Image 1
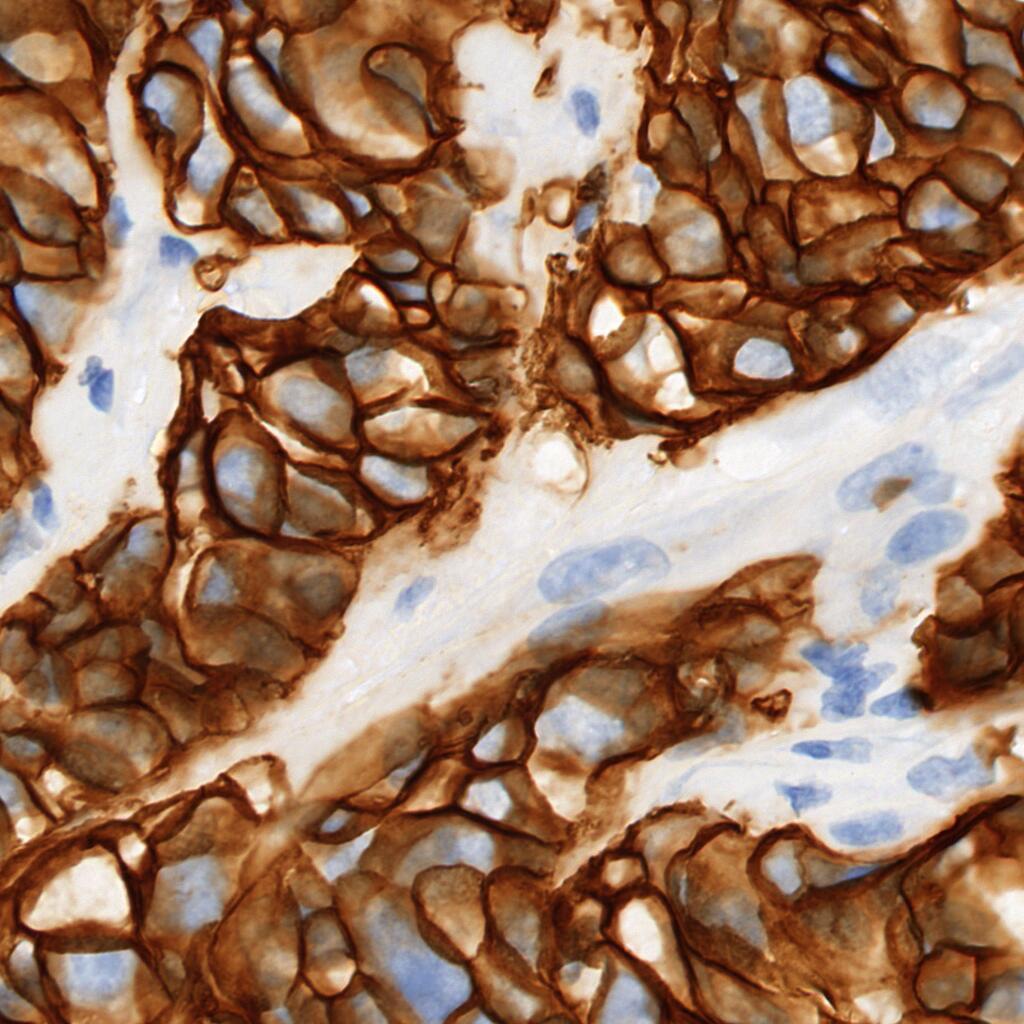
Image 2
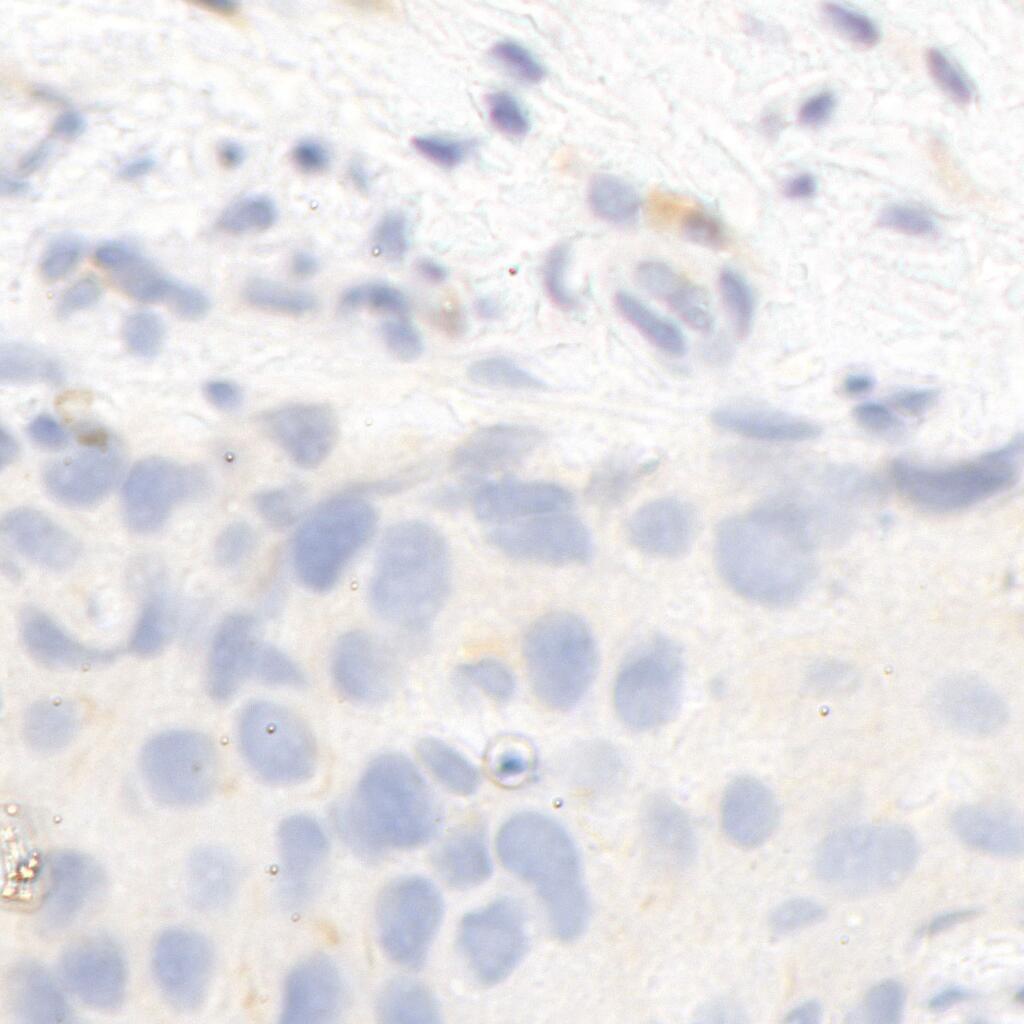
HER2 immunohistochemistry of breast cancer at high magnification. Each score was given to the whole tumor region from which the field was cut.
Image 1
The region scores 3+, a score defined as strong, complete circumferential membrane staining in more than 10% of tumor cells. The result is positive. A patient's HER2 score is read over the whole tumor, not one field.
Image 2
The region is negative for HER2 by immunohistochemistry (score 0).